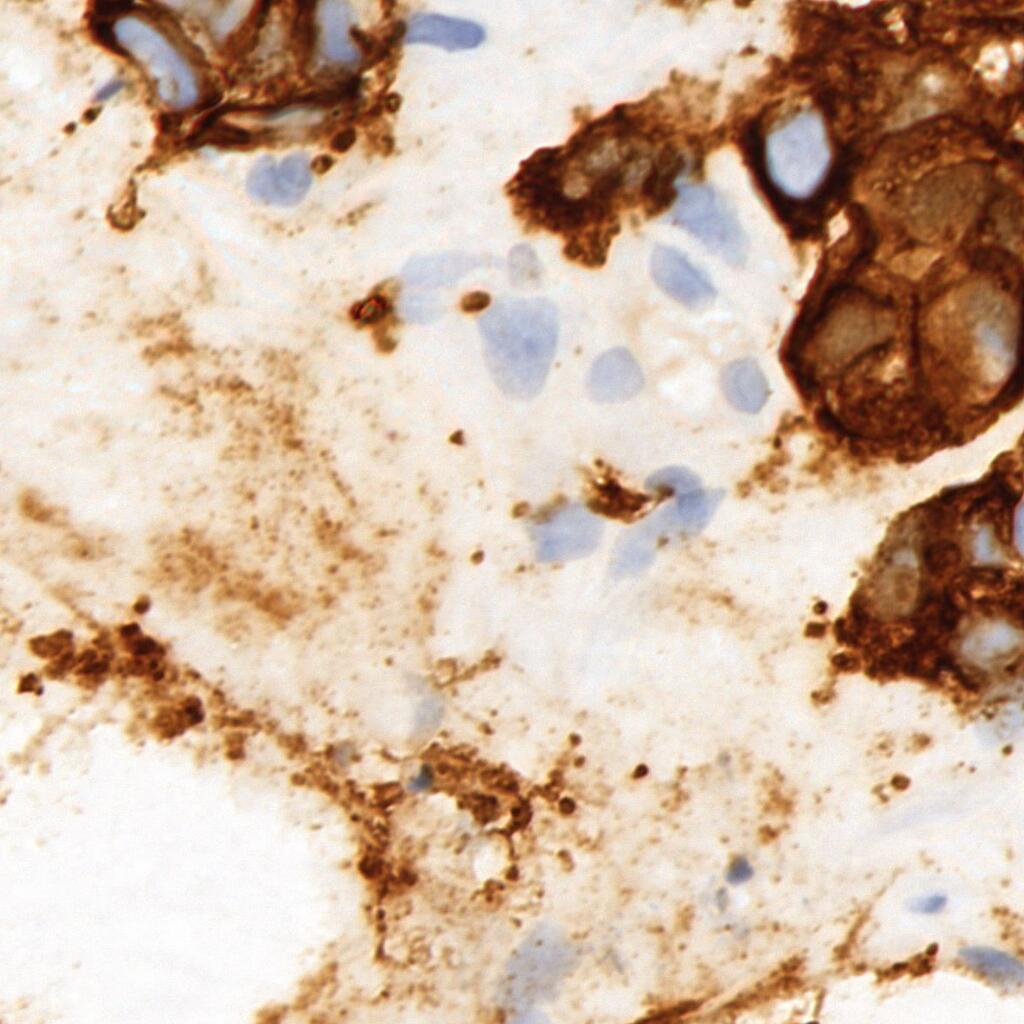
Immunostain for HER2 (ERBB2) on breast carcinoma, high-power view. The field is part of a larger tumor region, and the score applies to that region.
HER2 score of the region: 3+
Interpretation: positive